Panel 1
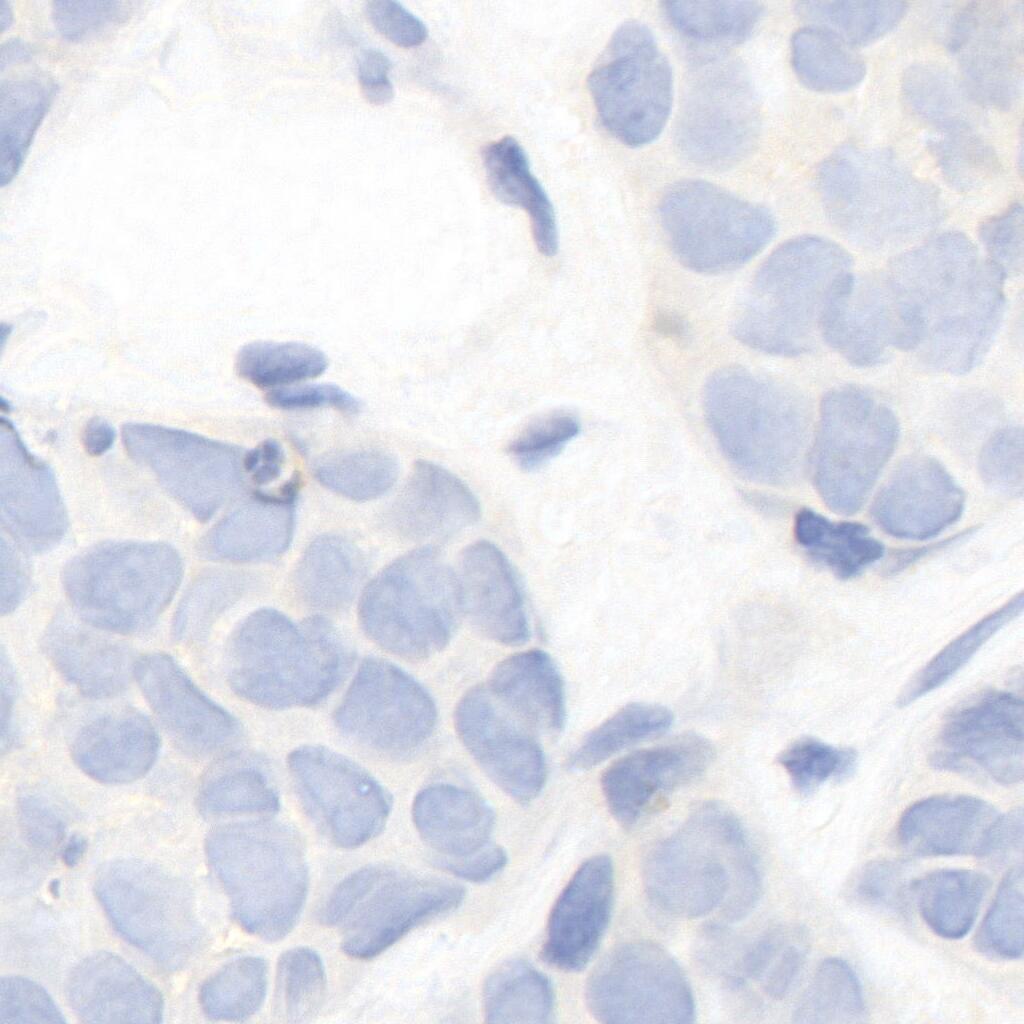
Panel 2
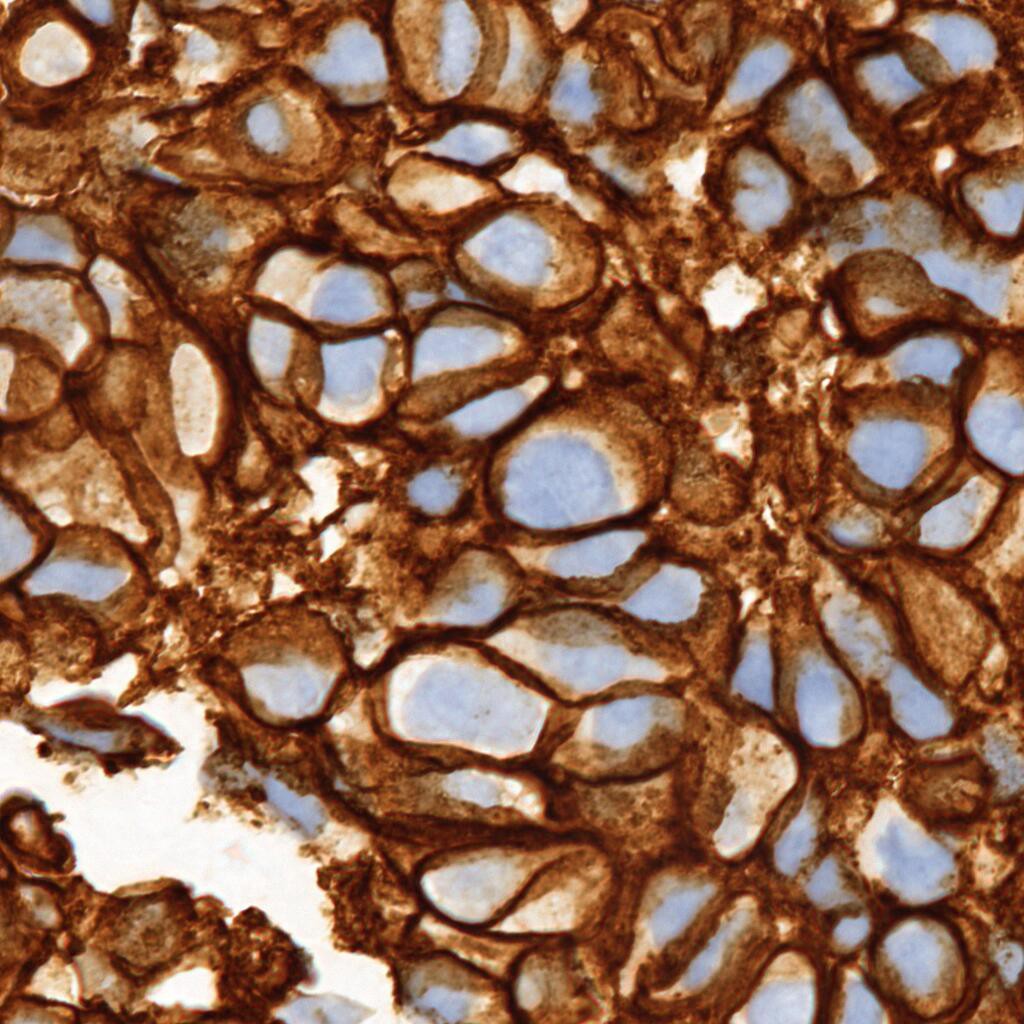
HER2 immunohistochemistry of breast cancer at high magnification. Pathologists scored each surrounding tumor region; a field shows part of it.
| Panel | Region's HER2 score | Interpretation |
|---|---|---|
| 1 | 0 | negative |
| 2 | 3+ | positive |